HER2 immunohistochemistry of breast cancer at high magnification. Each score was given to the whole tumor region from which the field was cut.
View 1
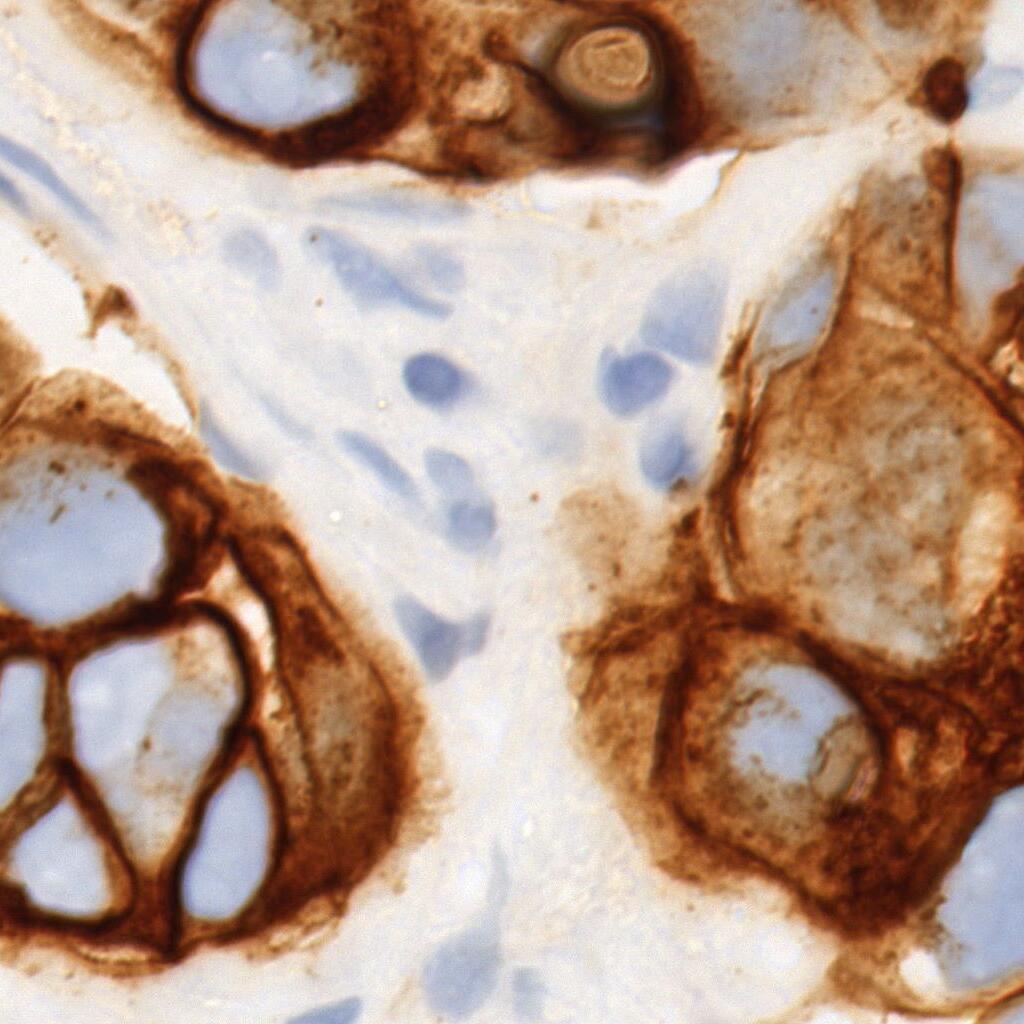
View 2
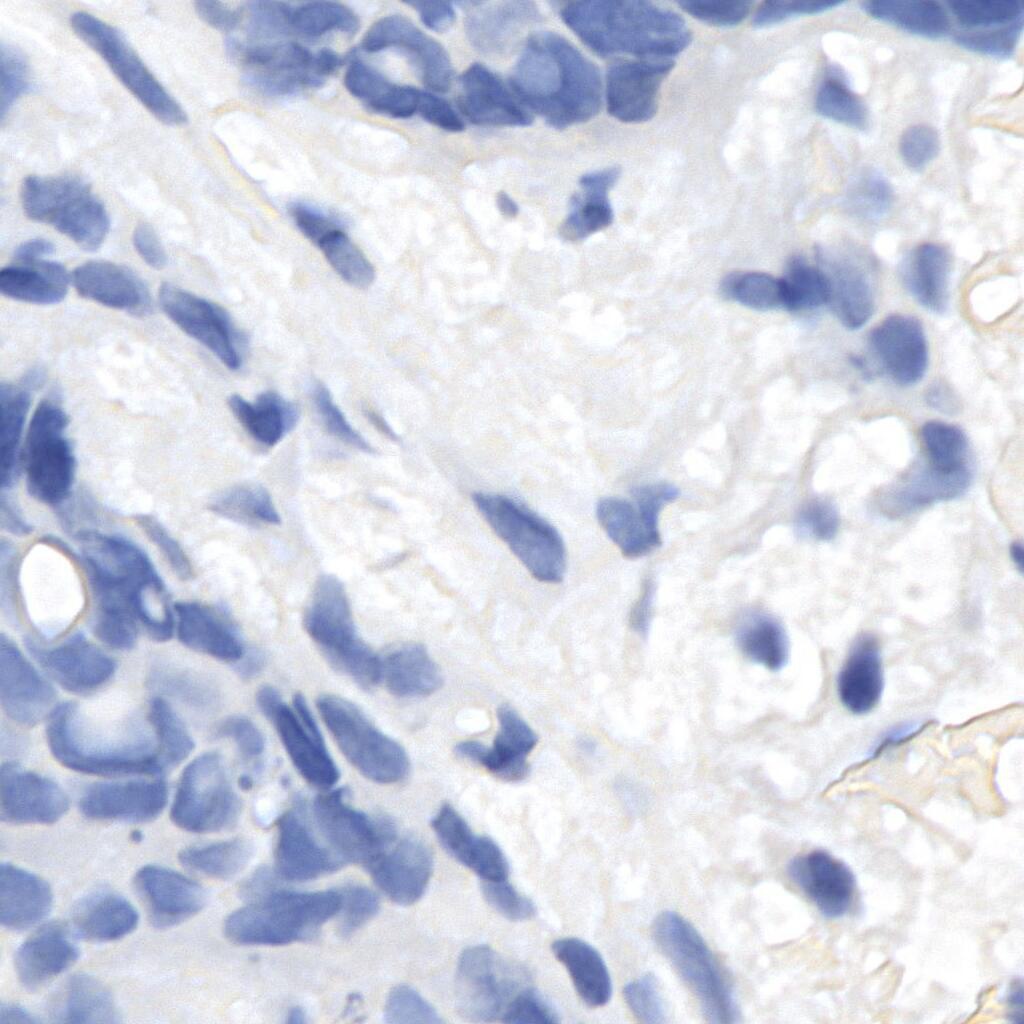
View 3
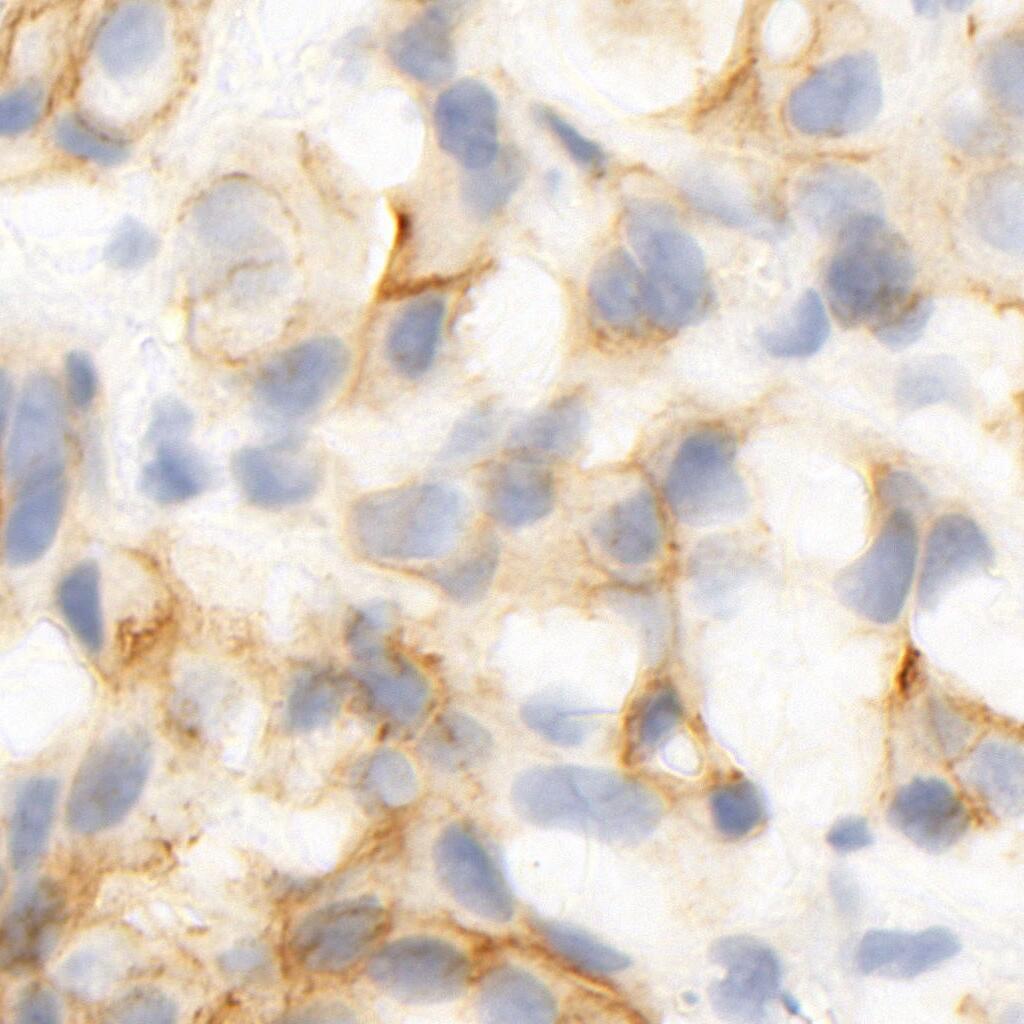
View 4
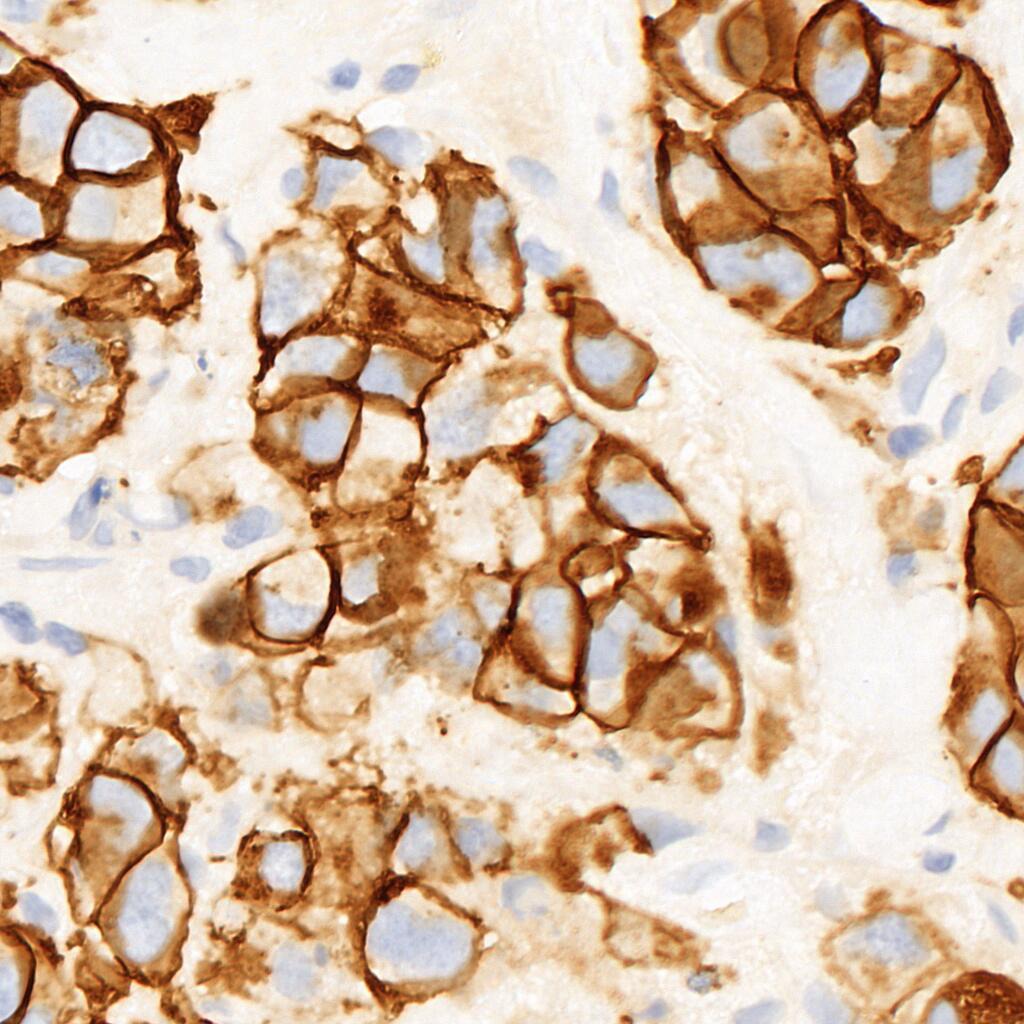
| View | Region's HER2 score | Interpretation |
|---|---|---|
| 1 | 3+ | positive |
| 2 | 0 | negative |
| 3 | 1+ | negative |
| 4 | 3+ | positive |